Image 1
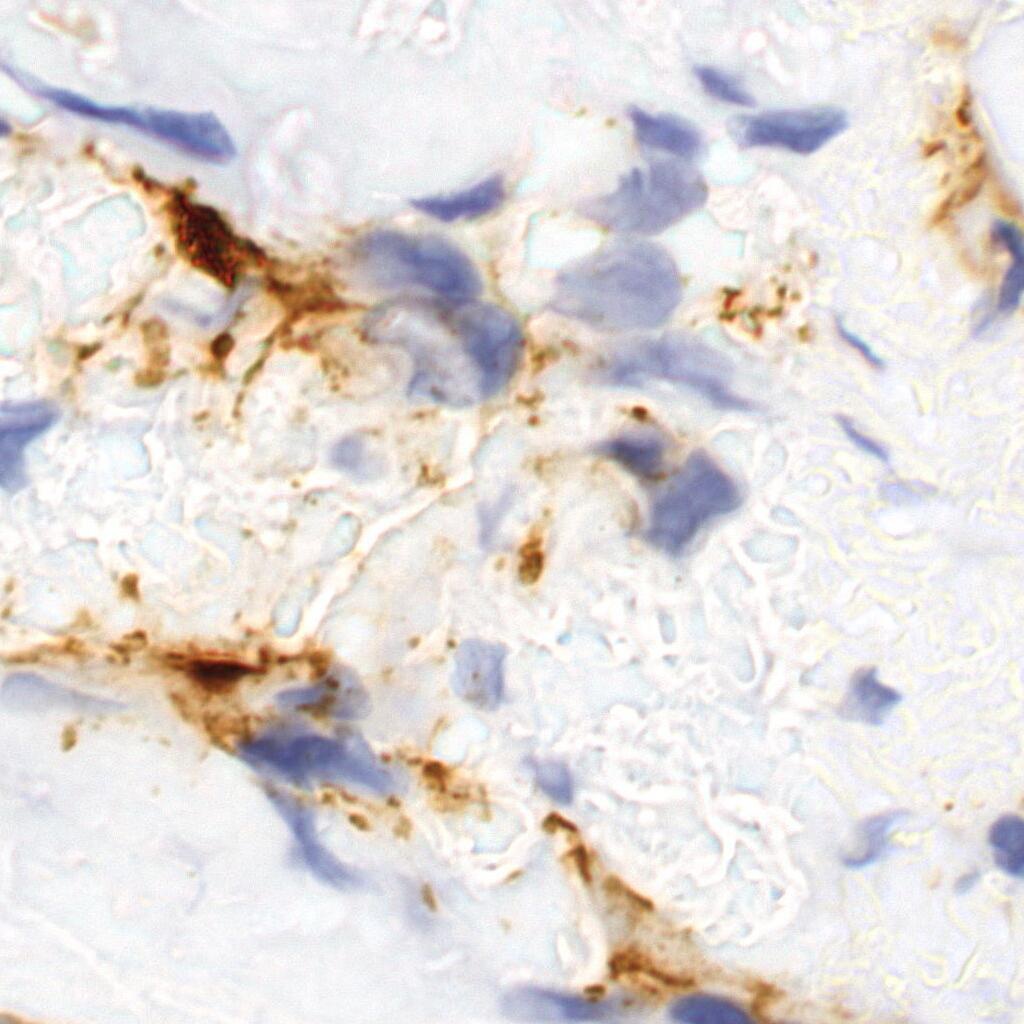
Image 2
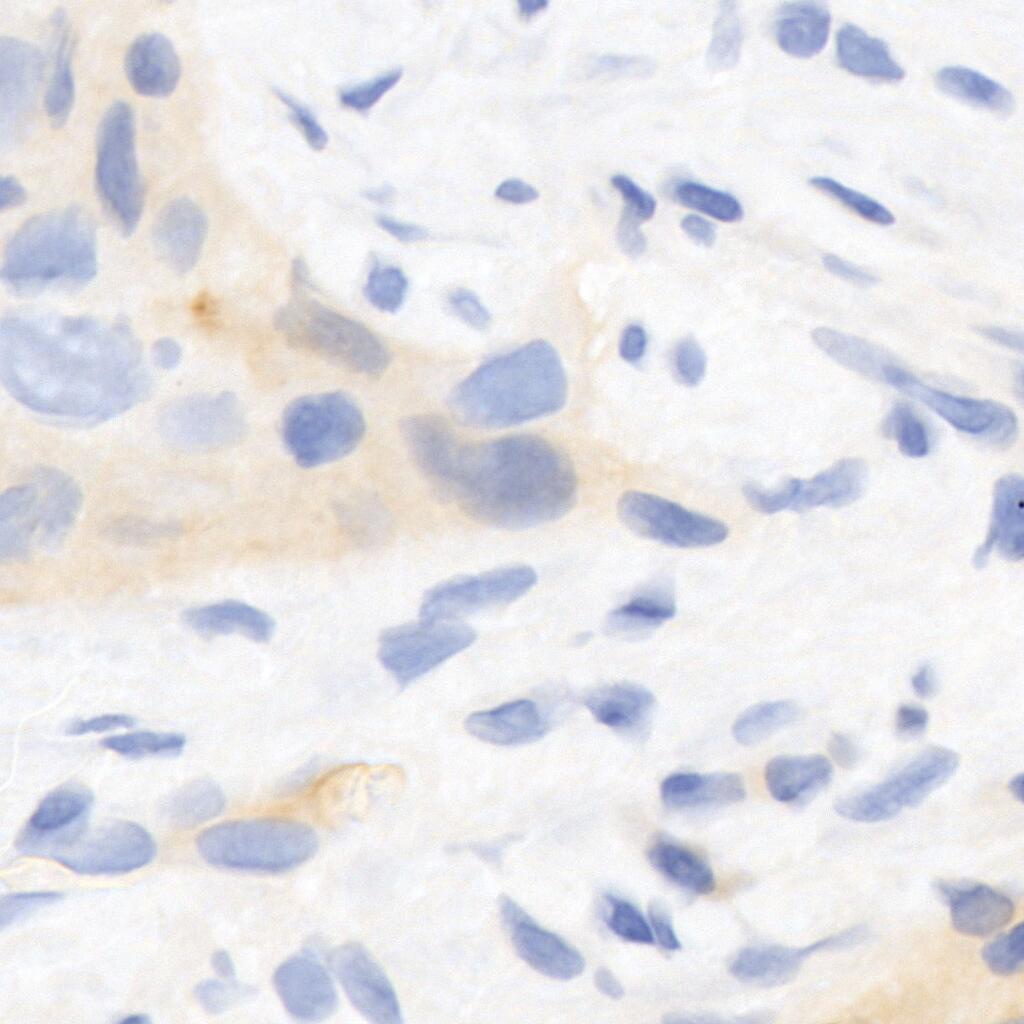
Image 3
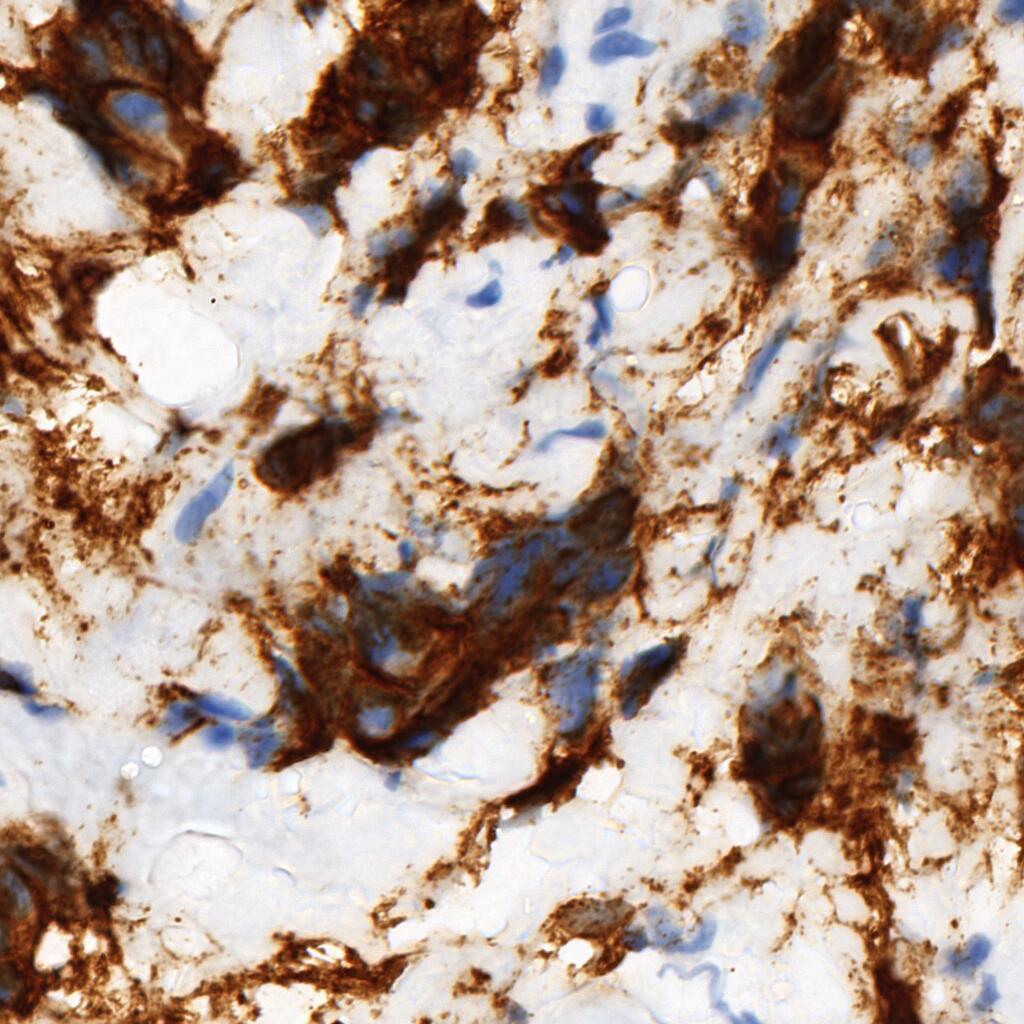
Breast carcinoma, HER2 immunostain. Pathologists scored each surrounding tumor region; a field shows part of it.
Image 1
Region's HER2 IHC score: 1+ (negative).
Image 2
The region is negative for HER2 by immunohistochemistry (score 0).
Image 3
The region is positive for HER2 by immunohistochemistry (score 3+).